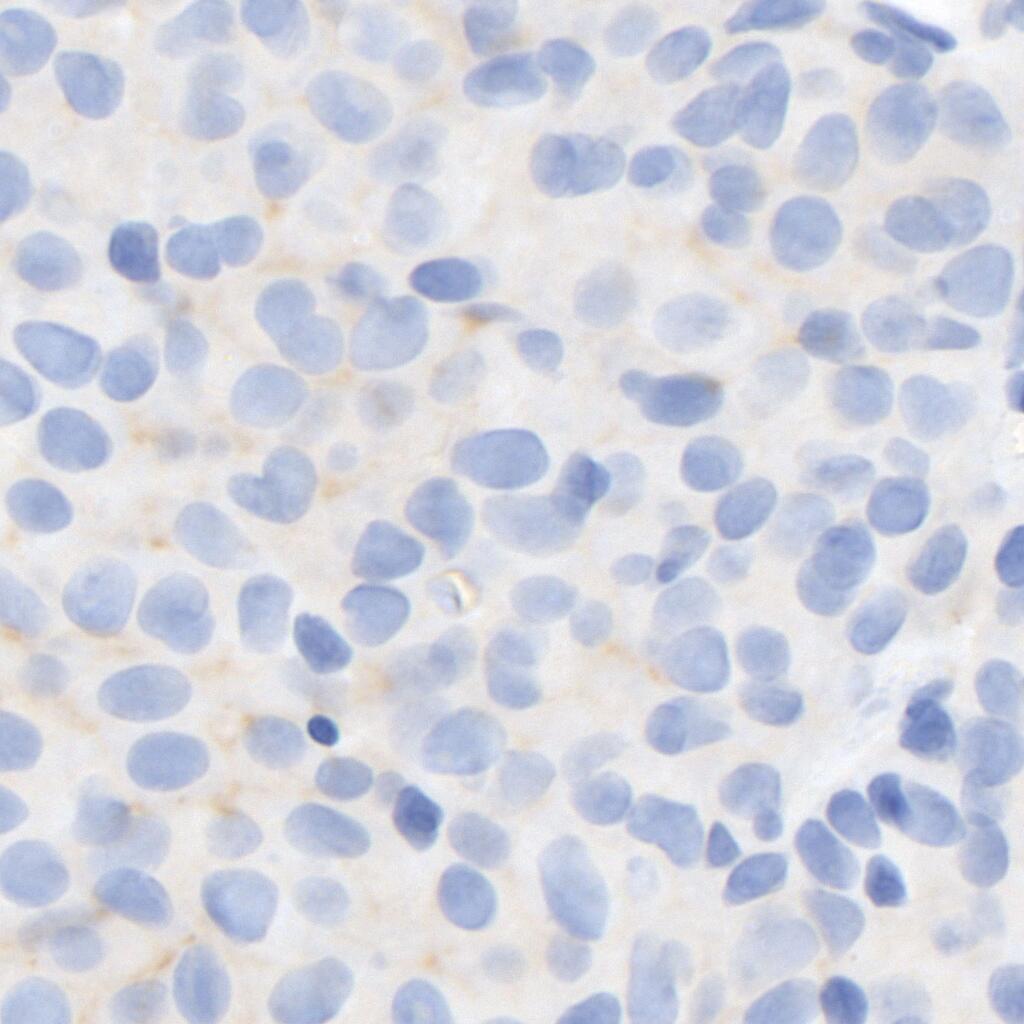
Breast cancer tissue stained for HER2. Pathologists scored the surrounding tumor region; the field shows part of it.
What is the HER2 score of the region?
The region is negative for HER2 by immunohistochemistry (score 0).